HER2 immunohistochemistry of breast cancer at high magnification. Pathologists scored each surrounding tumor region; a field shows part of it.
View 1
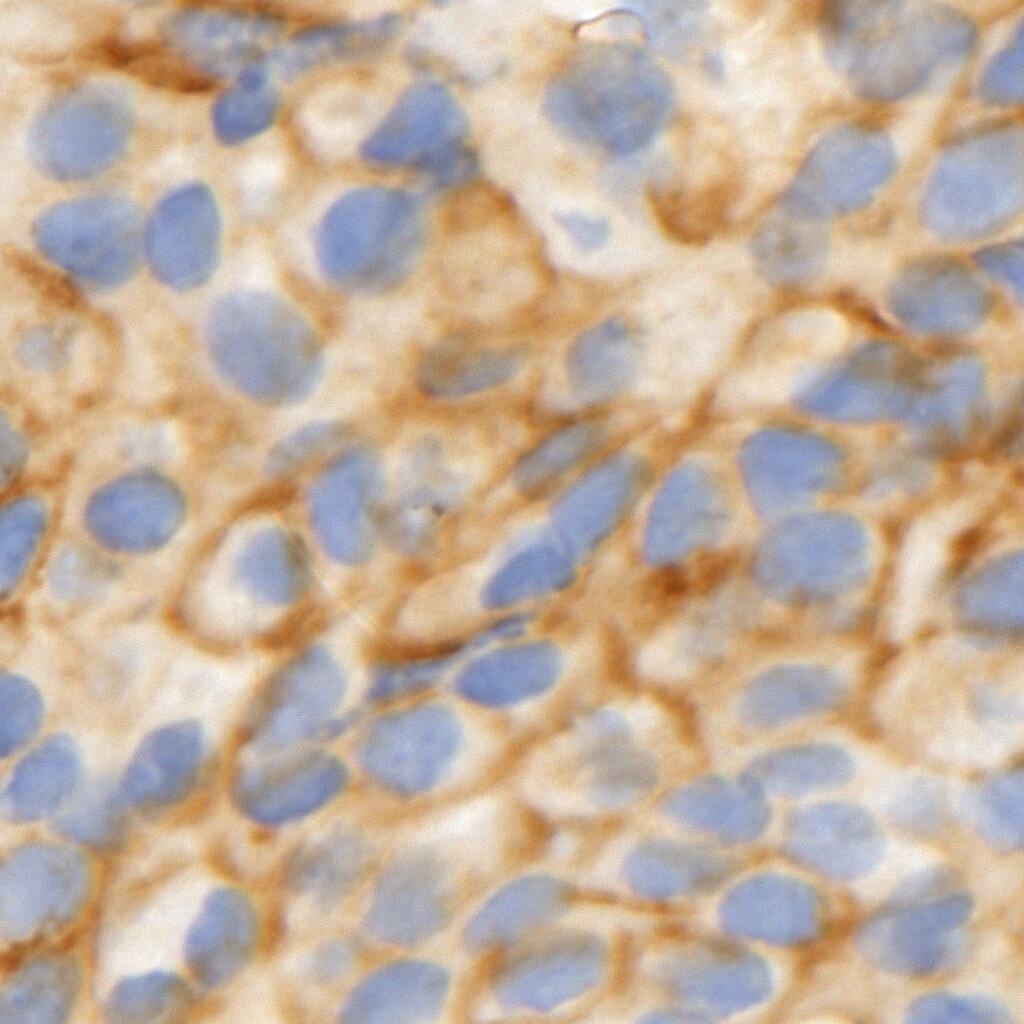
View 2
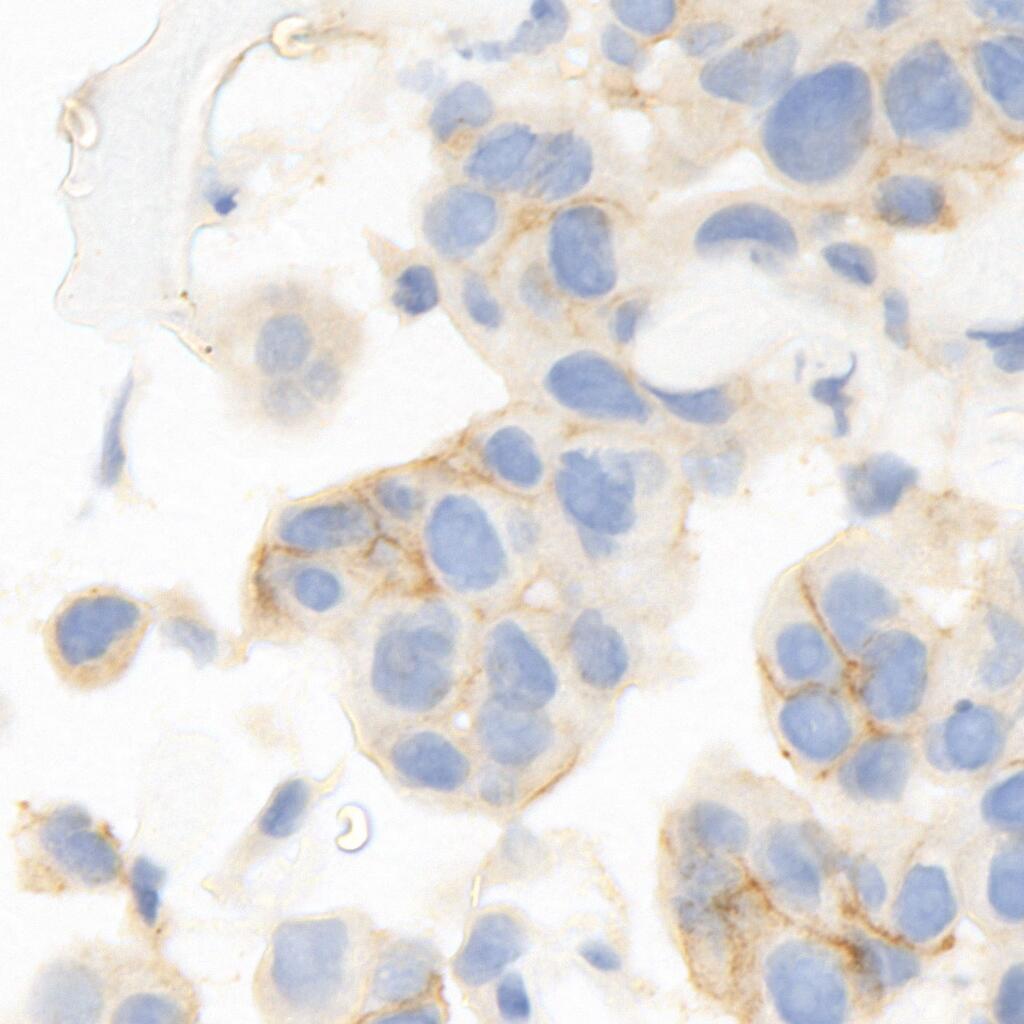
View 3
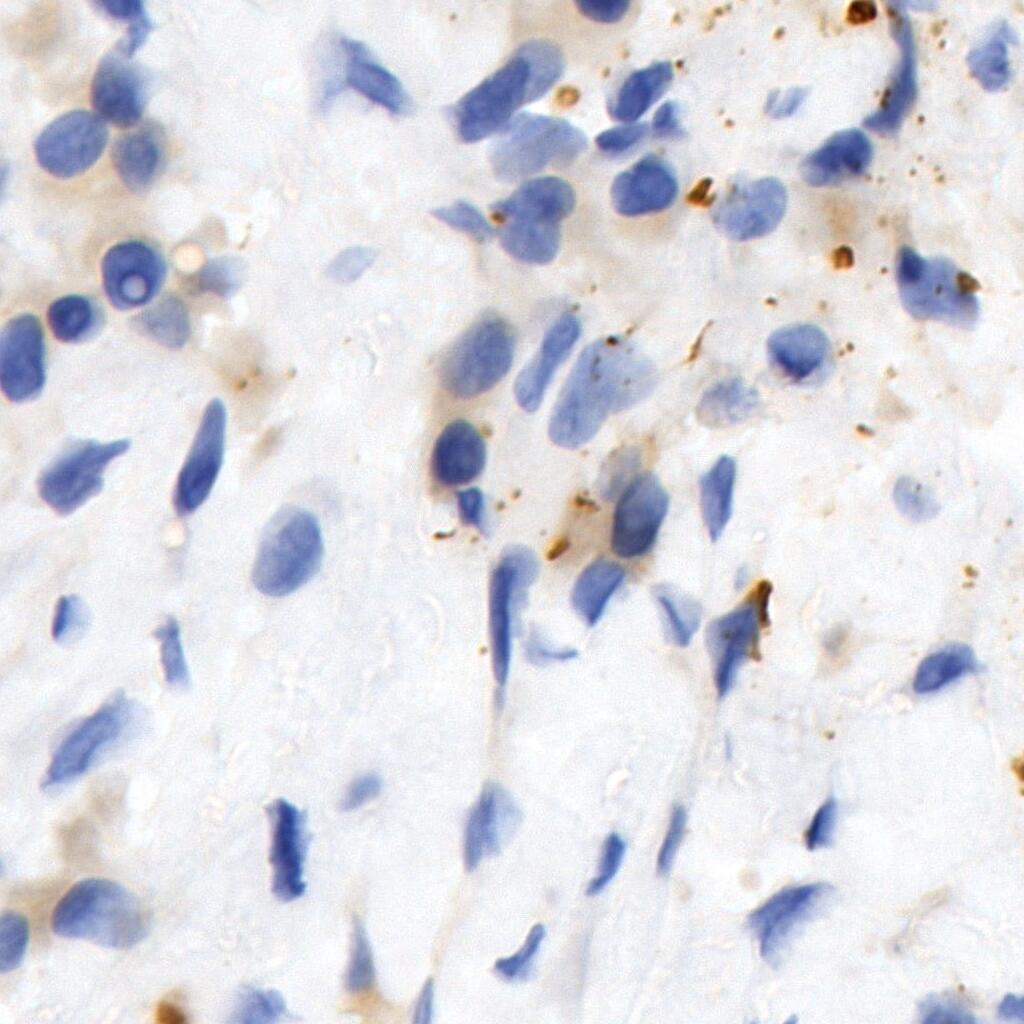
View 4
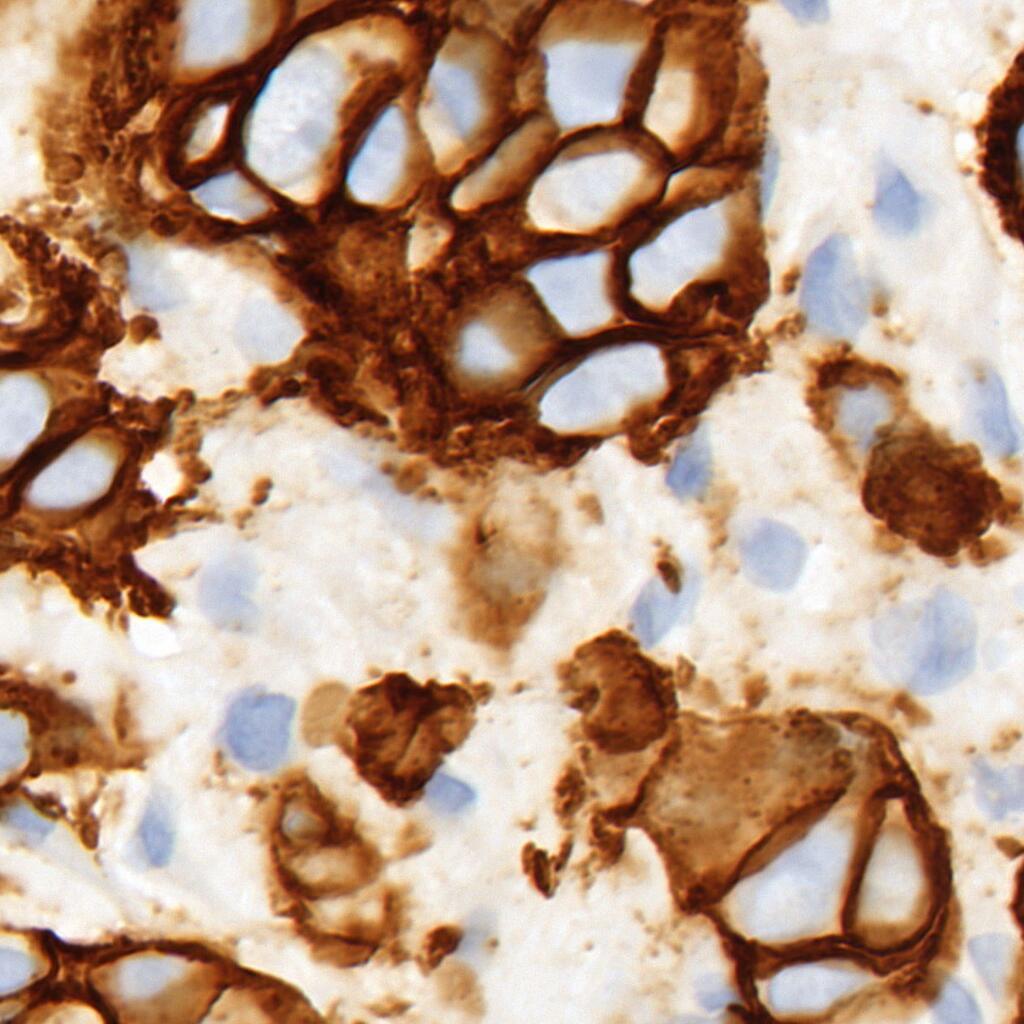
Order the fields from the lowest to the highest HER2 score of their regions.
View 3 (0), View 2 (1+), View 1 (2+), View 4 (3+).
View 1: equivocal.
View 2: negative.
View 3: negative.
View 4: positive.